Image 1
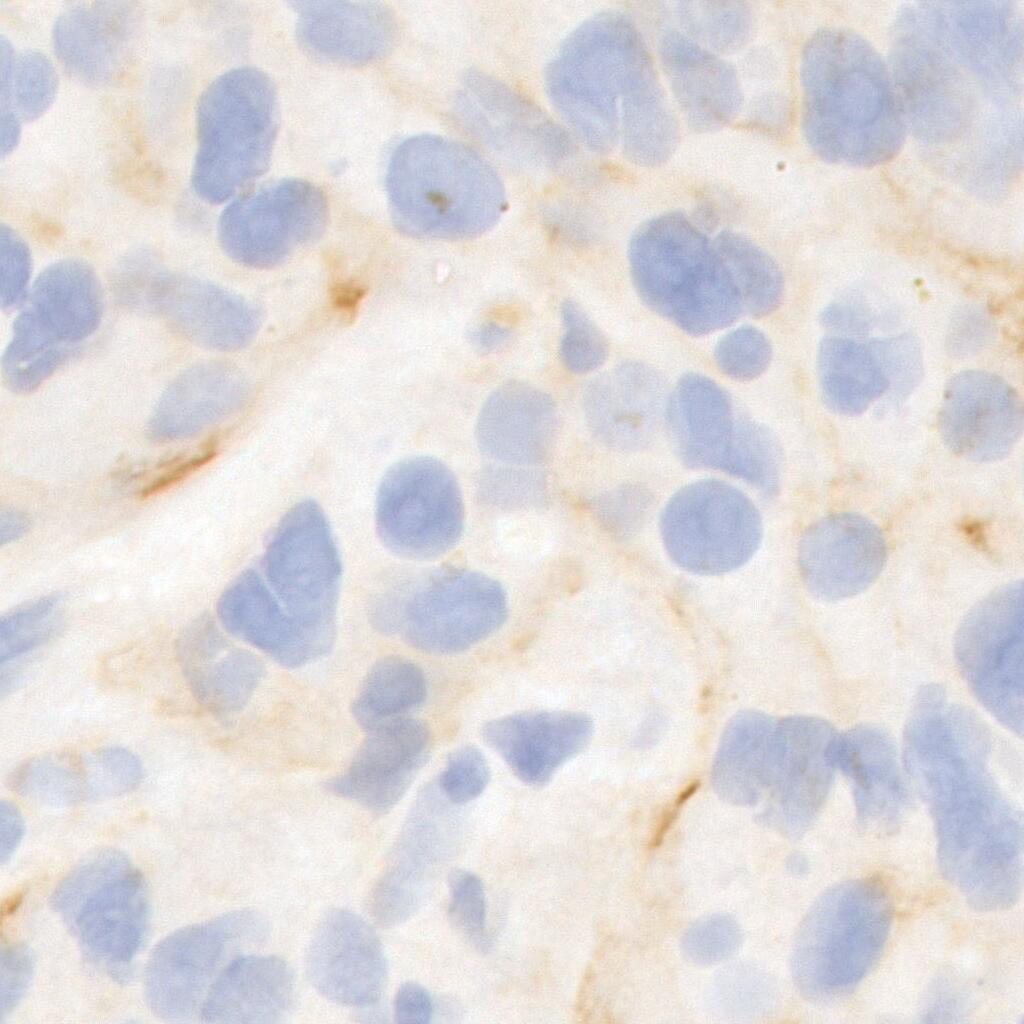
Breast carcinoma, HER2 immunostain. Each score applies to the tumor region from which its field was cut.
Region's HER2 IHC score: 1+ (negative).
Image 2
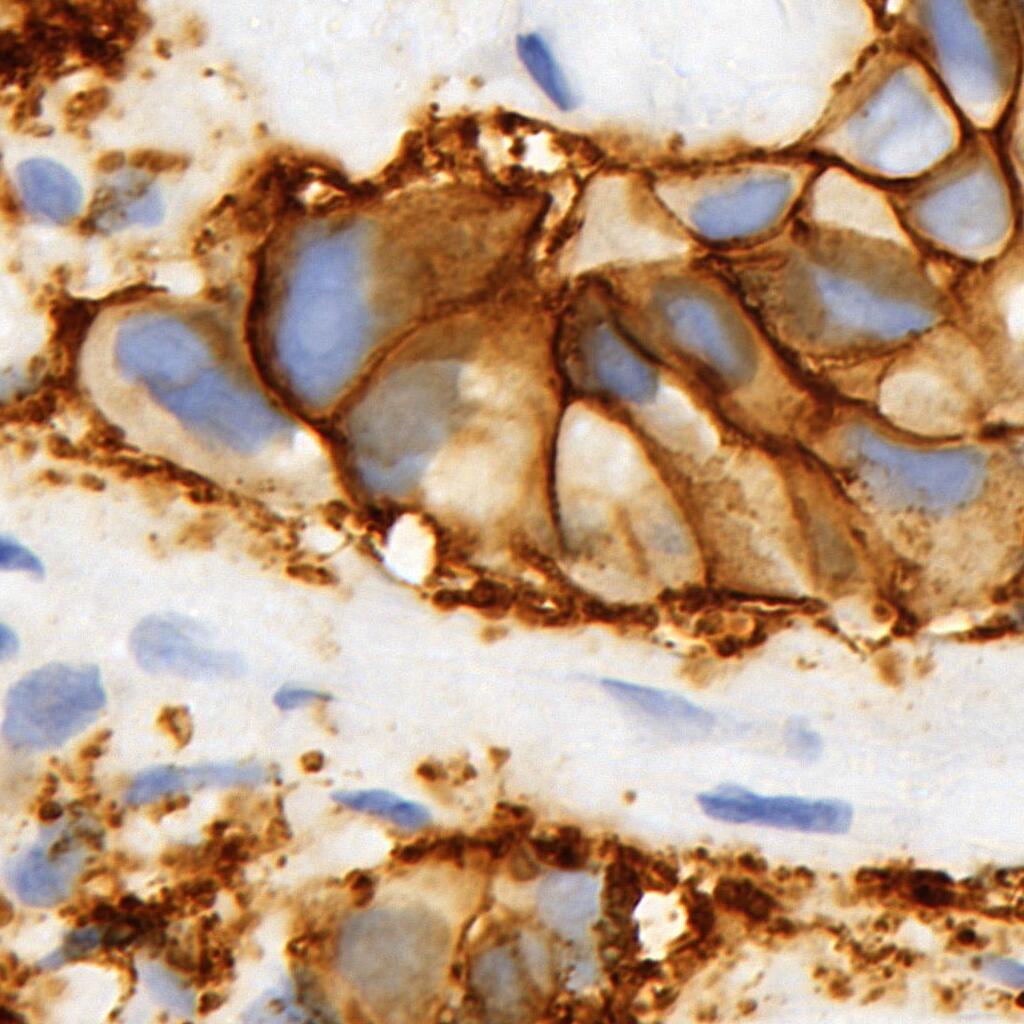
The region scores 3+, a score defined as strong, complete circumferential membrane staining in more than 10% of tumor cells. The result is positive.